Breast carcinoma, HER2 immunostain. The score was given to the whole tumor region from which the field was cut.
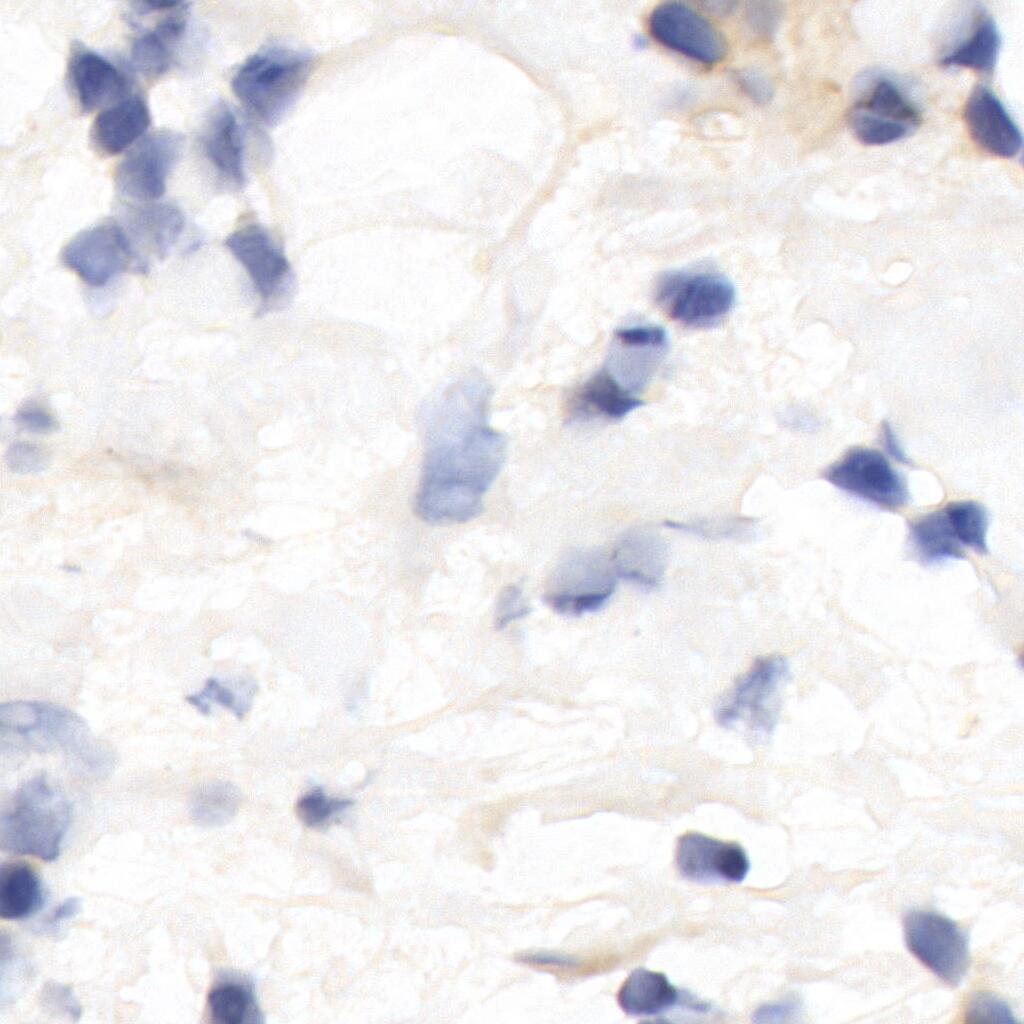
HER2 score of the region: 0
Interpretation: negative